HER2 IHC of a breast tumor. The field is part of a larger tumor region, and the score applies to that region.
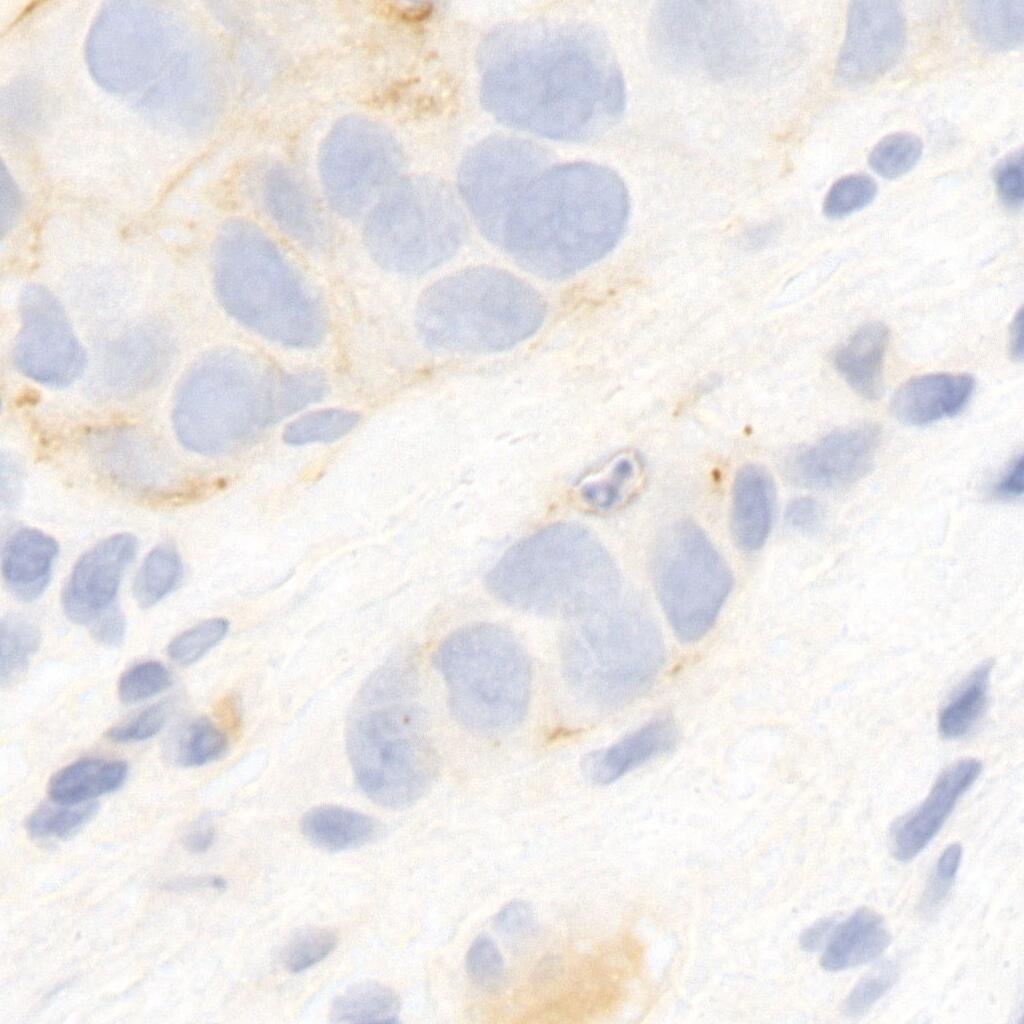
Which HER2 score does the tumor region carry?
Region's HER2 IHC score: 1+, negative. This score means faint or weak, incomplete membrane staining. A patient's HER2 score is read over the whole tumor, not one field.